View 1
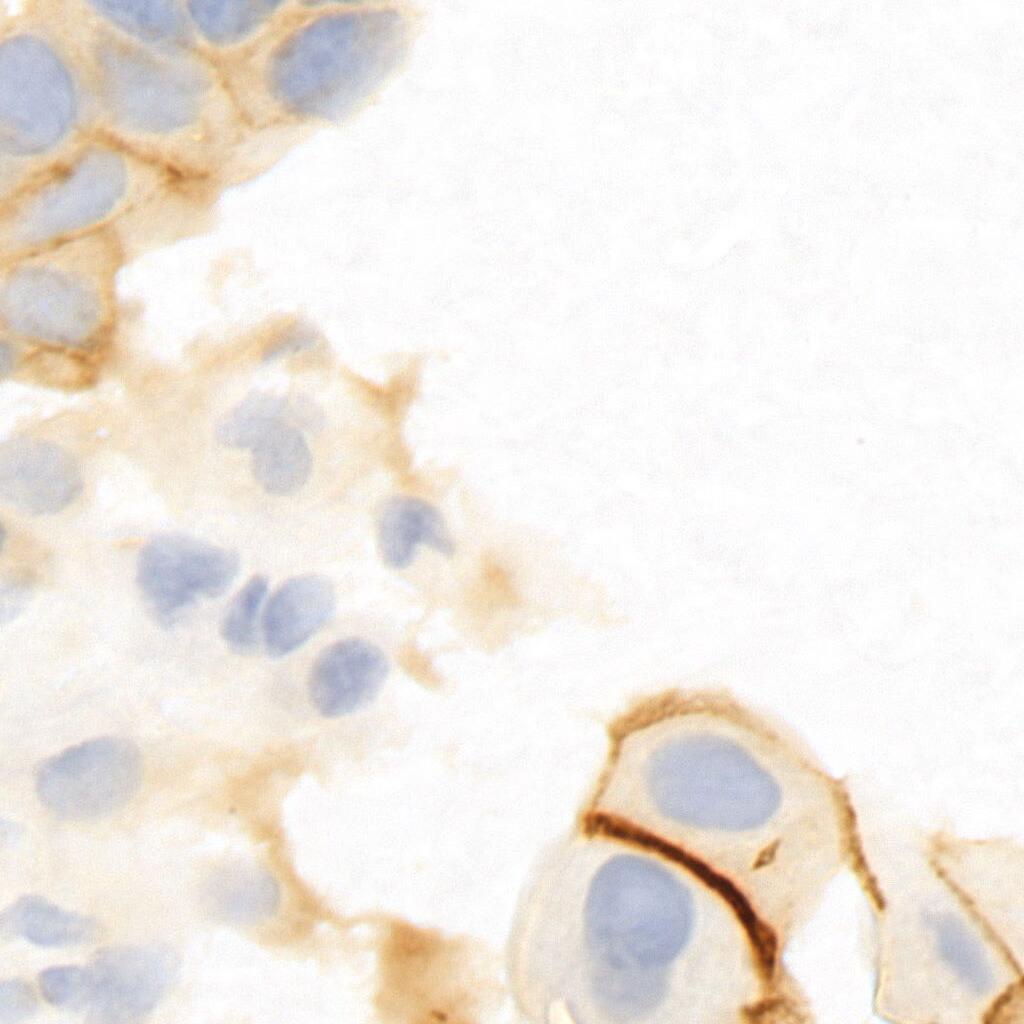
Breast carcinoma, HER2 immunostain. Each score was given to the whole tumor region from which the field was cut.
IHC score of the tumor region: 1+, negative.
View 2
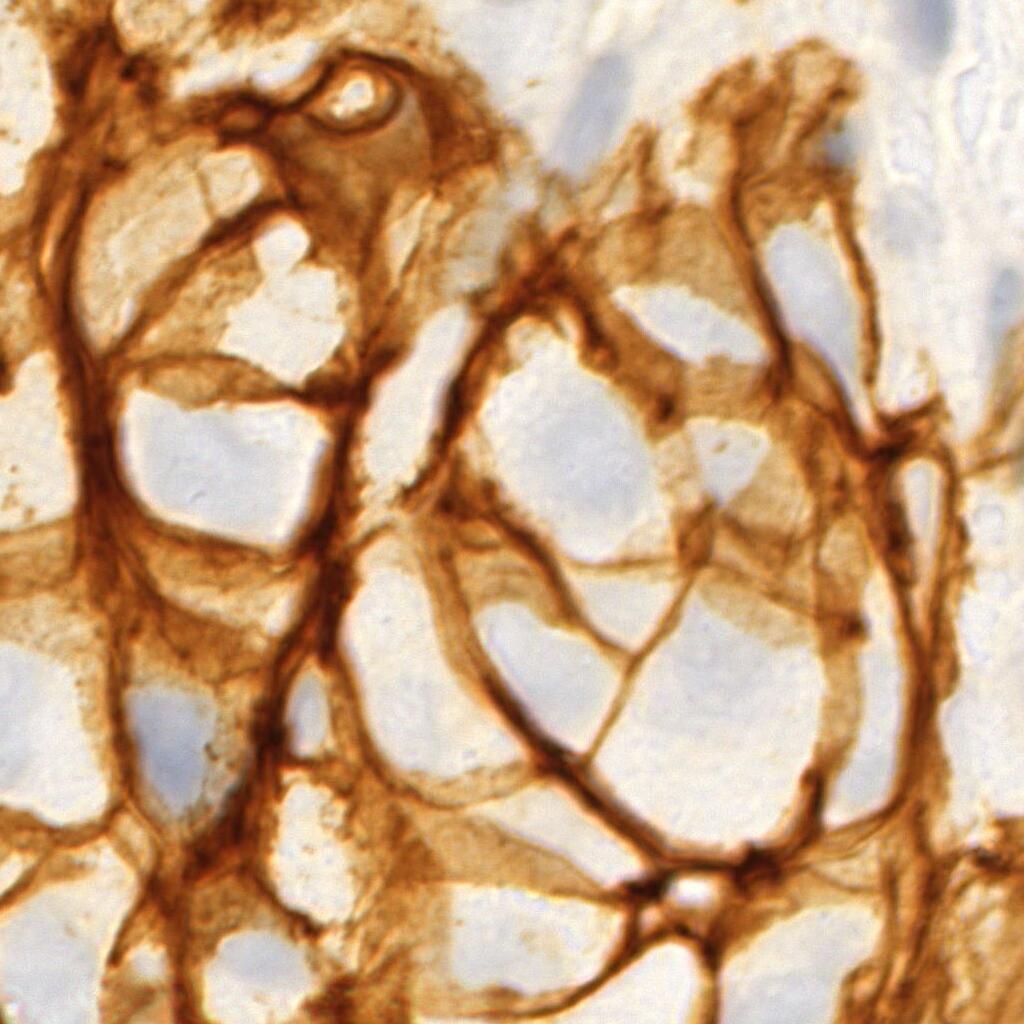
IHC score of the tumor region: 3+, positive.